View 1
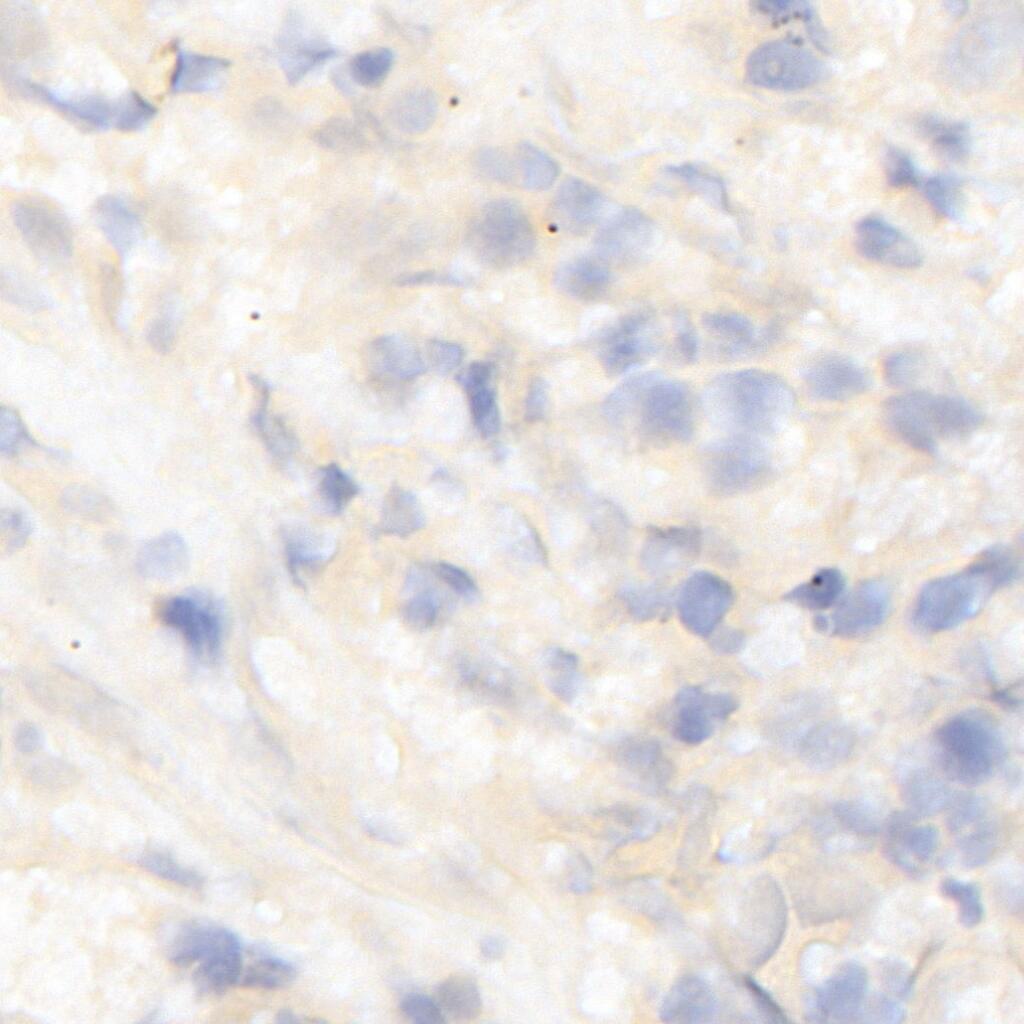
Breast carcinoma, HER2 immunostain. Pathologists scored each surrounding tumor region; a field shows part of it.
{"region_her2_ihc_score": "0", "interpretation": "negative"}
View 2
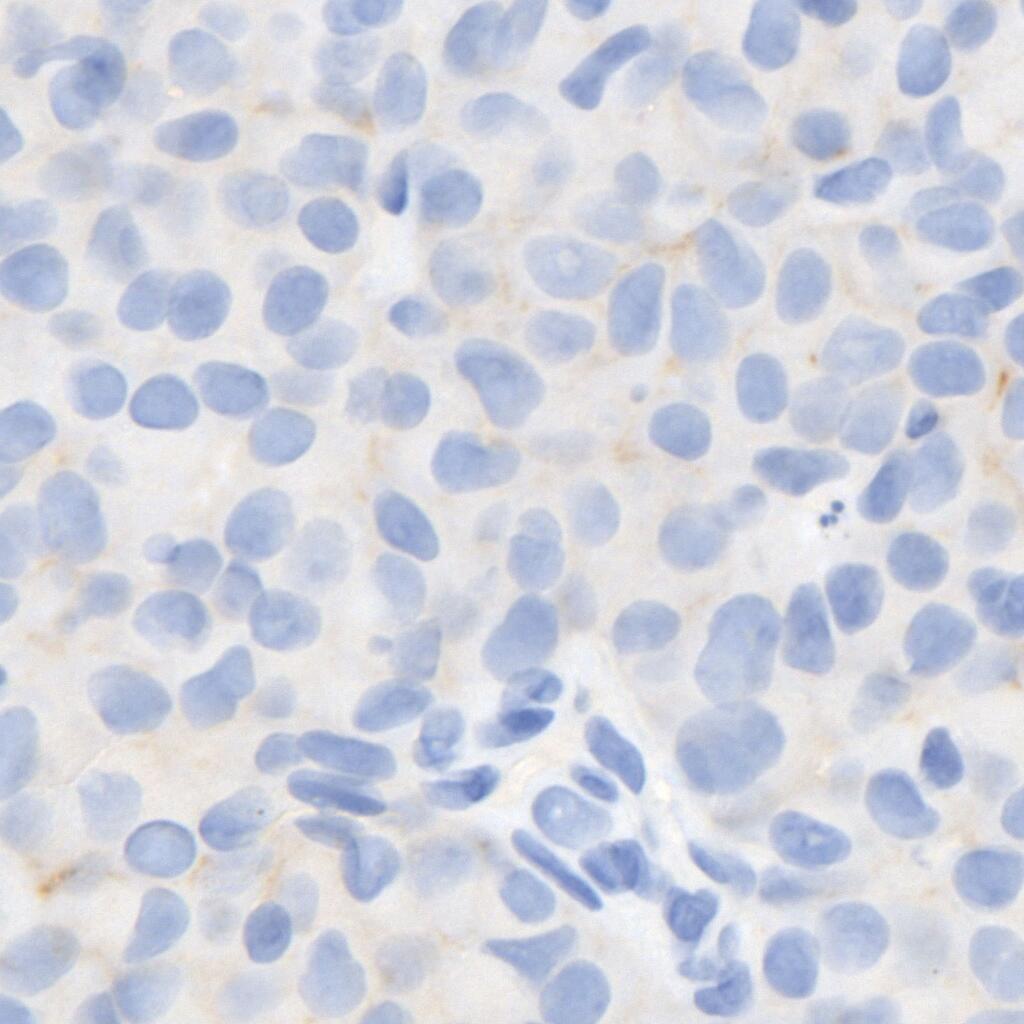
{"region_her2_ihc_score": "0", "interpretation": "negative"}
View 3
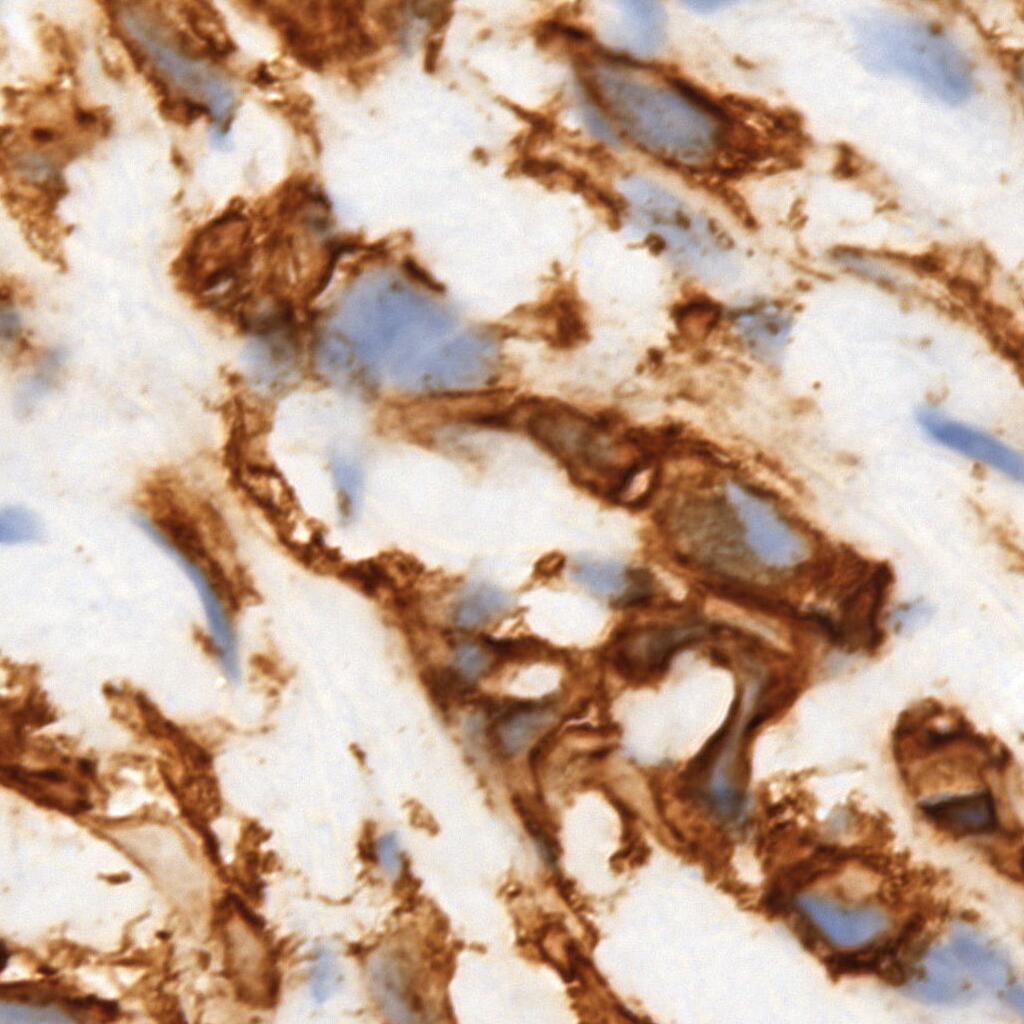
{"region_her2_score": "3+", "interpretation": "positive"}
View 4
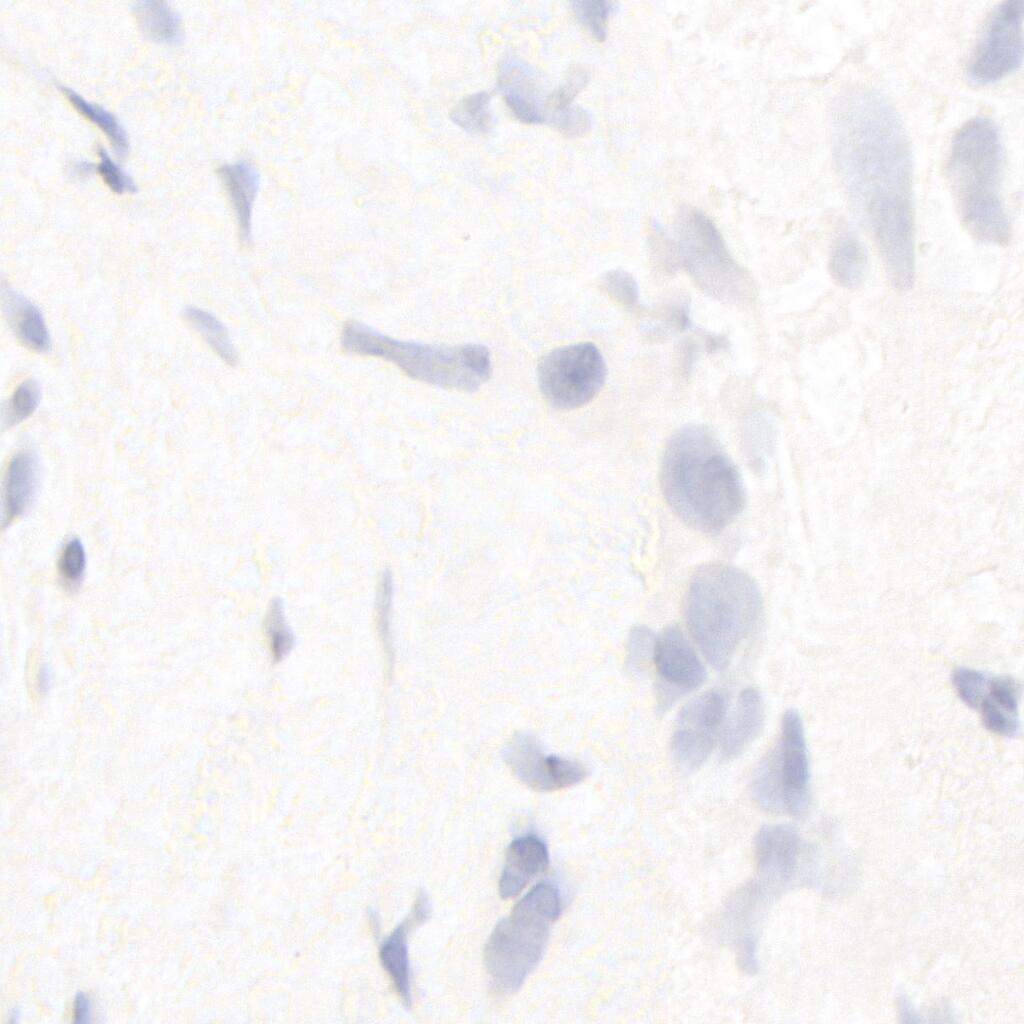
{"region_her2_ihc_score": "0", "interpretation": "negative"}